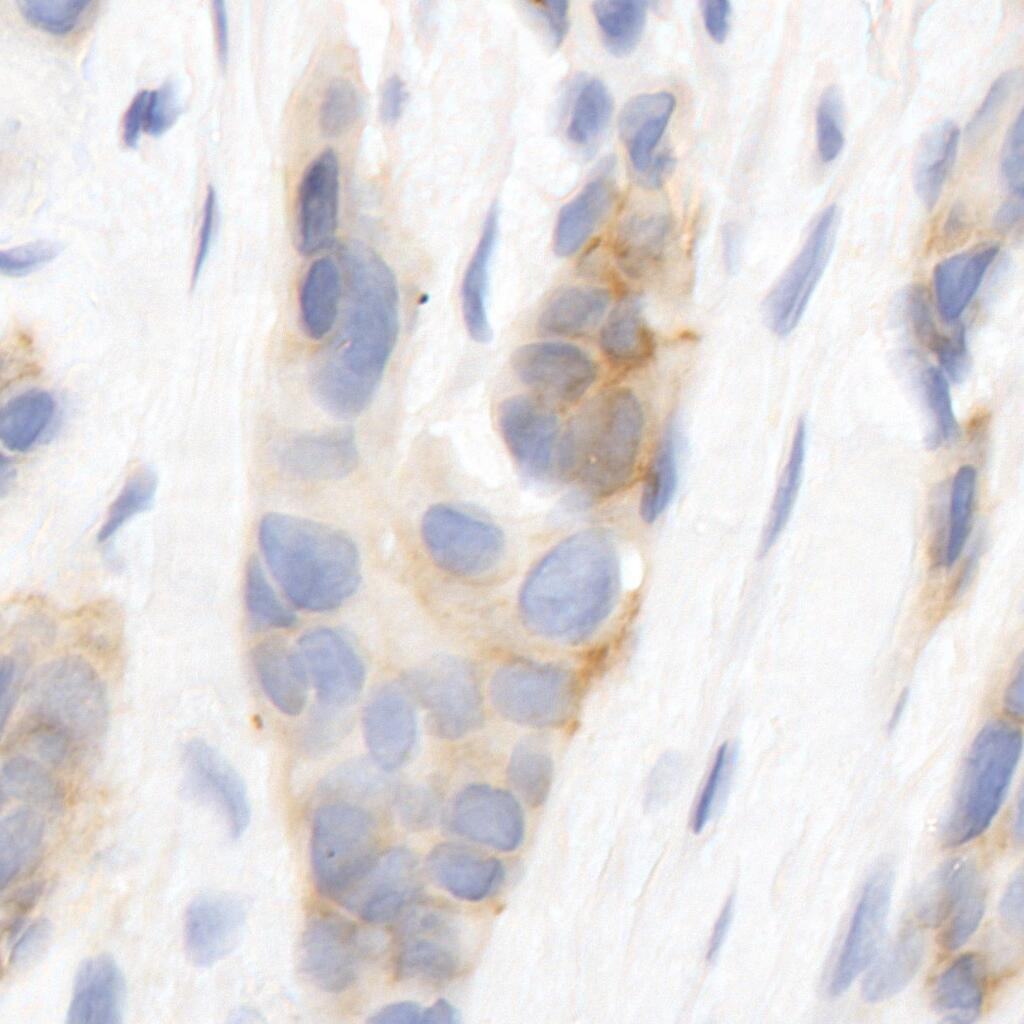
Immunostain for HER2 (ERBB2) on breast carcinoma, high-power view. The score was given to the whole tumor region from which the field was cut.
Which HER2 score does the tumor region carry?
IHC score of the tumor region: 1+ (negative).